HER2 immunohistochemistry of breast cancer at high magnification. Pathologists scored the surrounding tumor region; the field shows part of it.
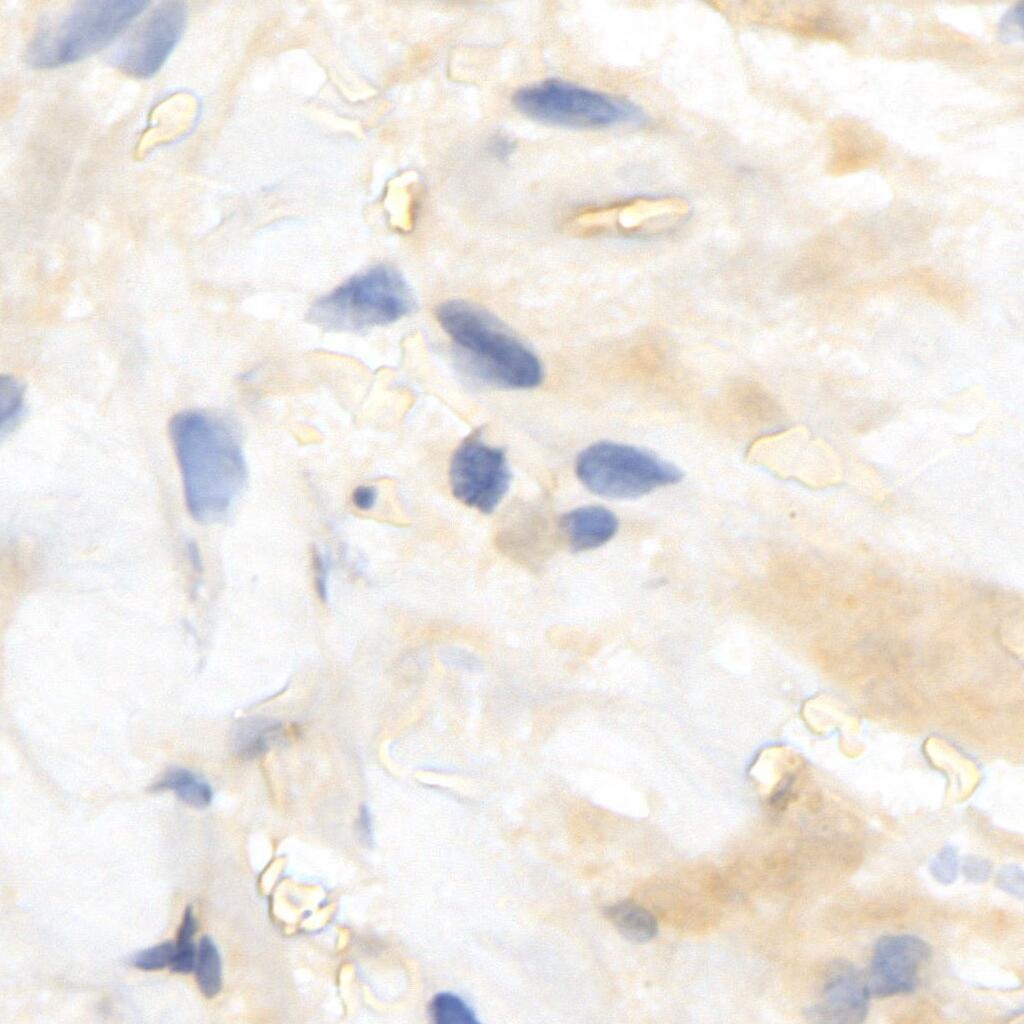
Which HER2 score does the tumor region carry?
Region's HER2 IHC score: 0, negative.